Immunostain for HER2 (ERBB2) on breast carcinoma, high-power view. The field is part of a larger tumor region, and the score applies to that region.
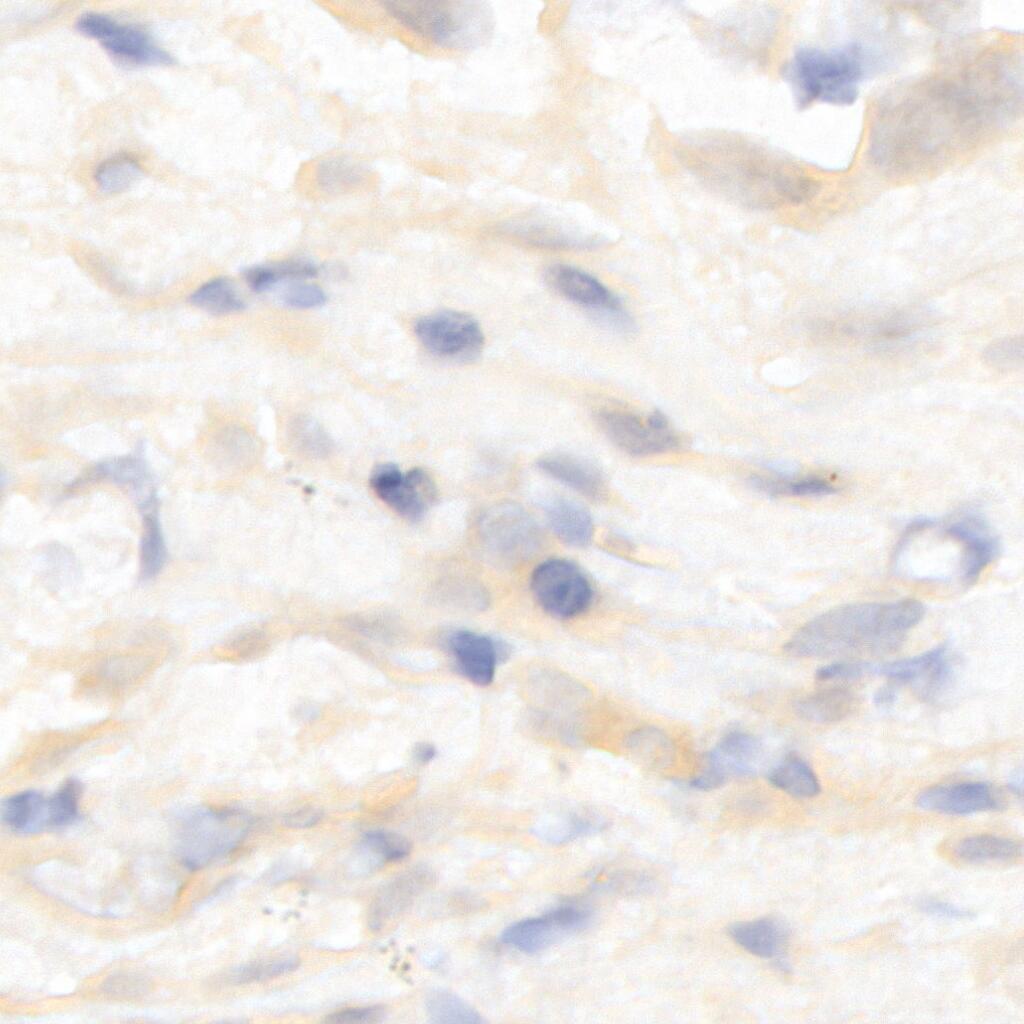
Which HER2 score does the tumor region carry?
IHC score of the tumor region: 0 (negative).